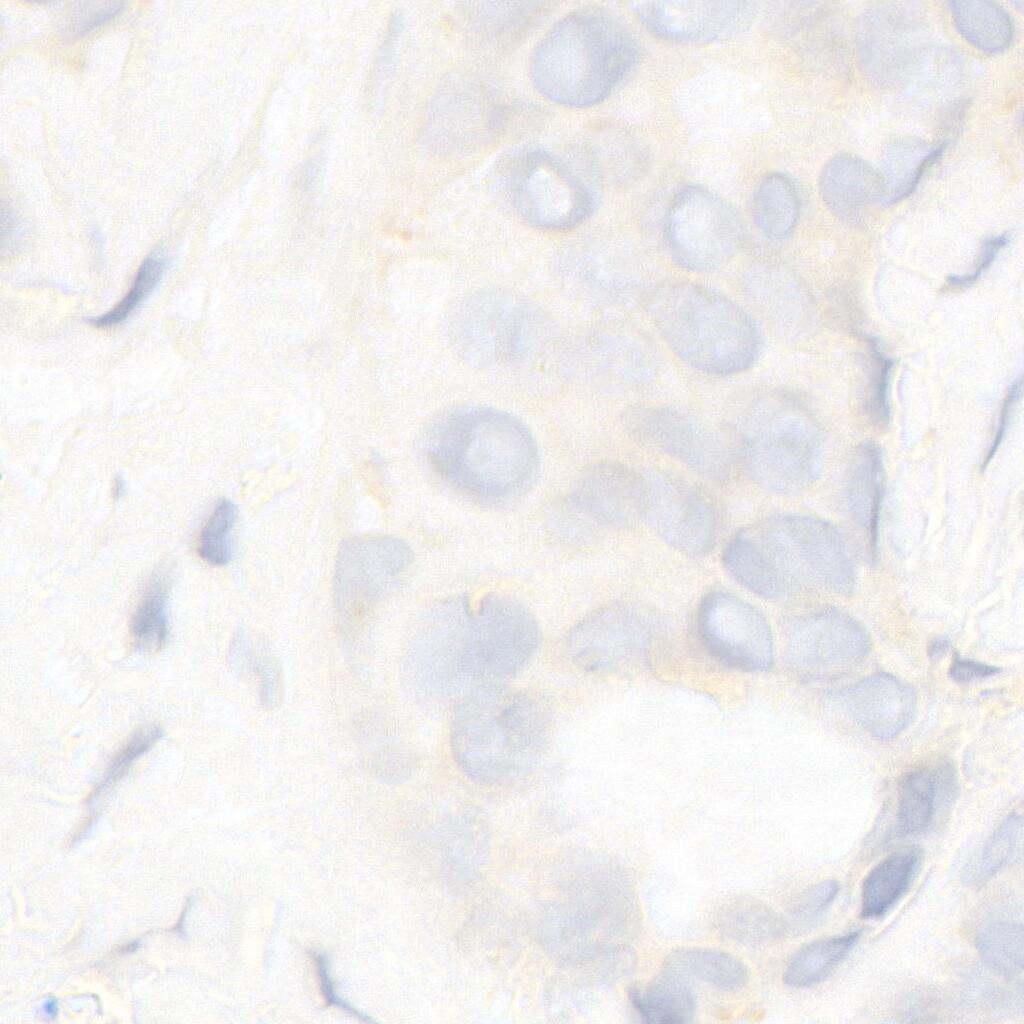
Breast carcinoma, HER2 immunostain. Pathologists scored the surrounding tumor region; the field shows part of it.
The region scores 0, which is negative.